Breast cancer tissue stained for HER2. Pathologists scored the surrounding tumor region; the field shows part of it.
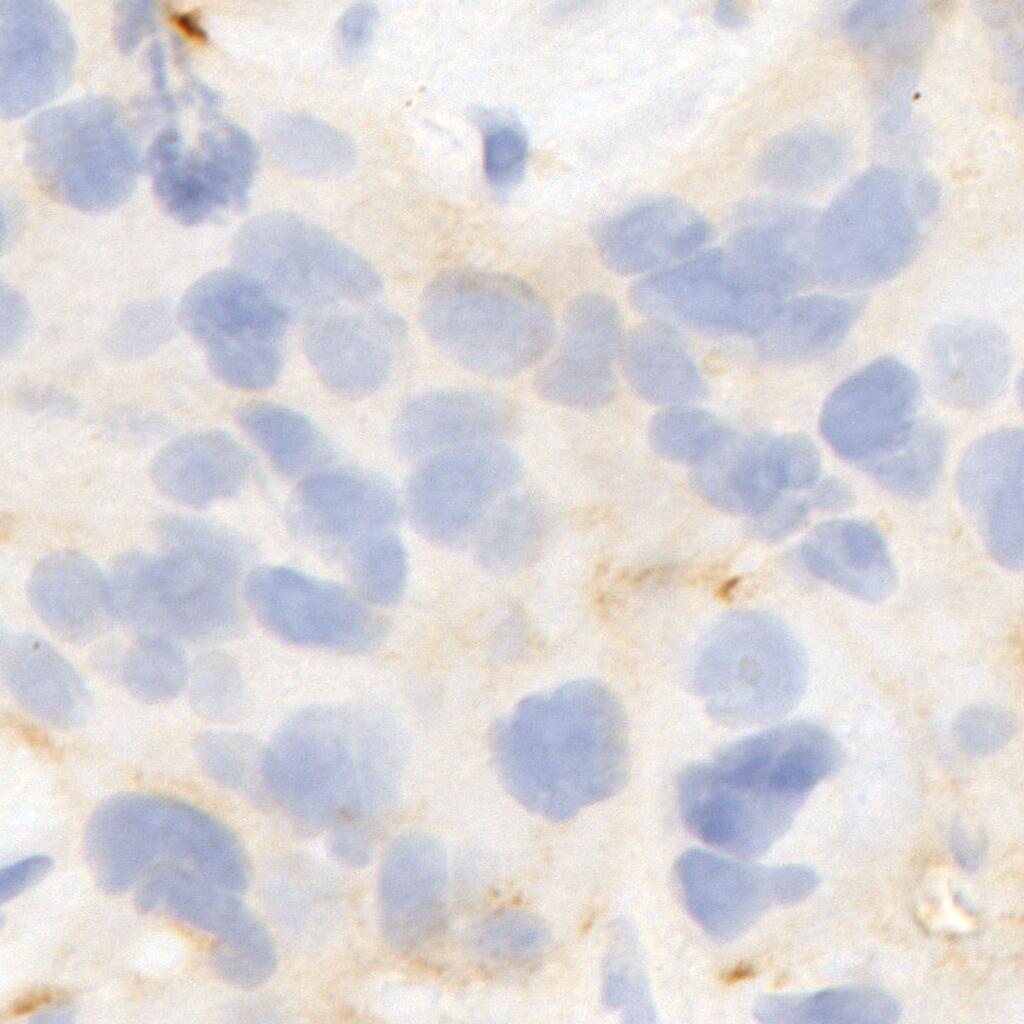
The region is negative for HER2 by immunohistochemistry (score 1+).